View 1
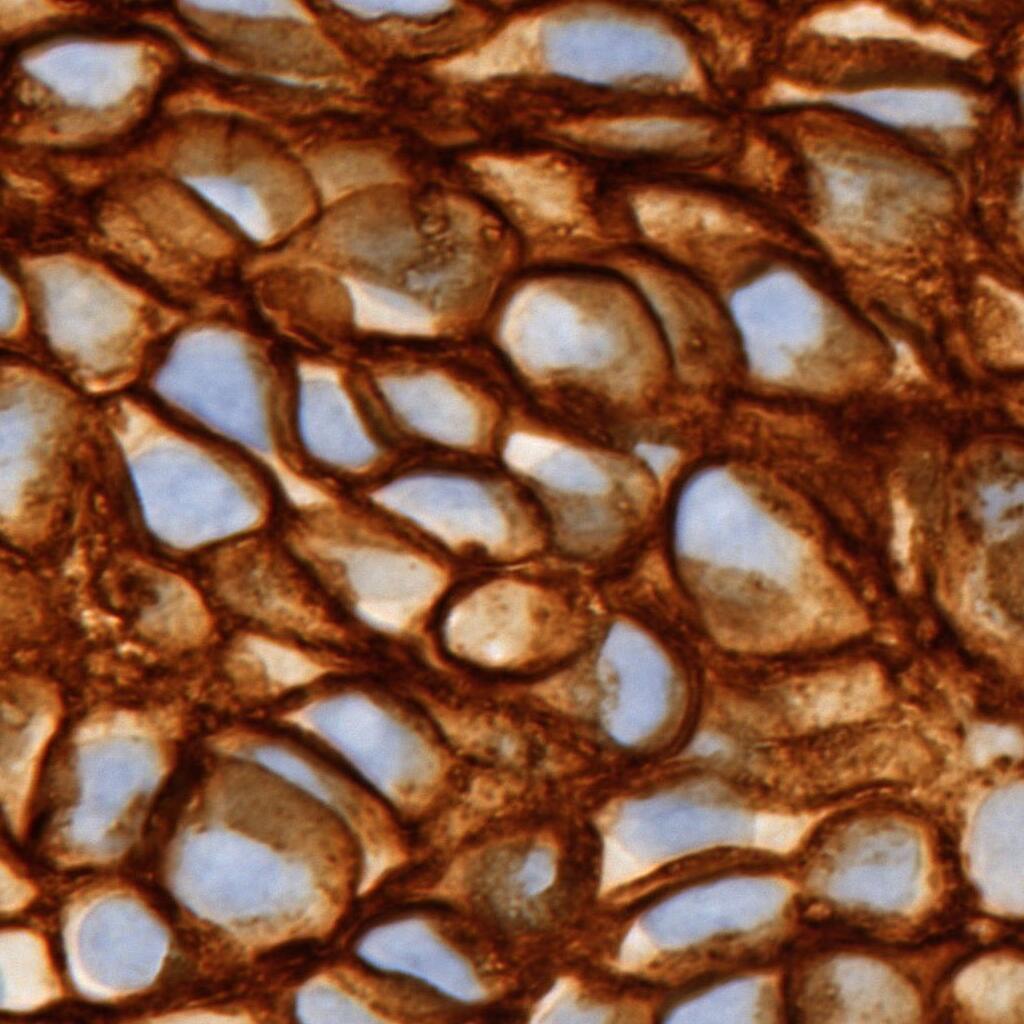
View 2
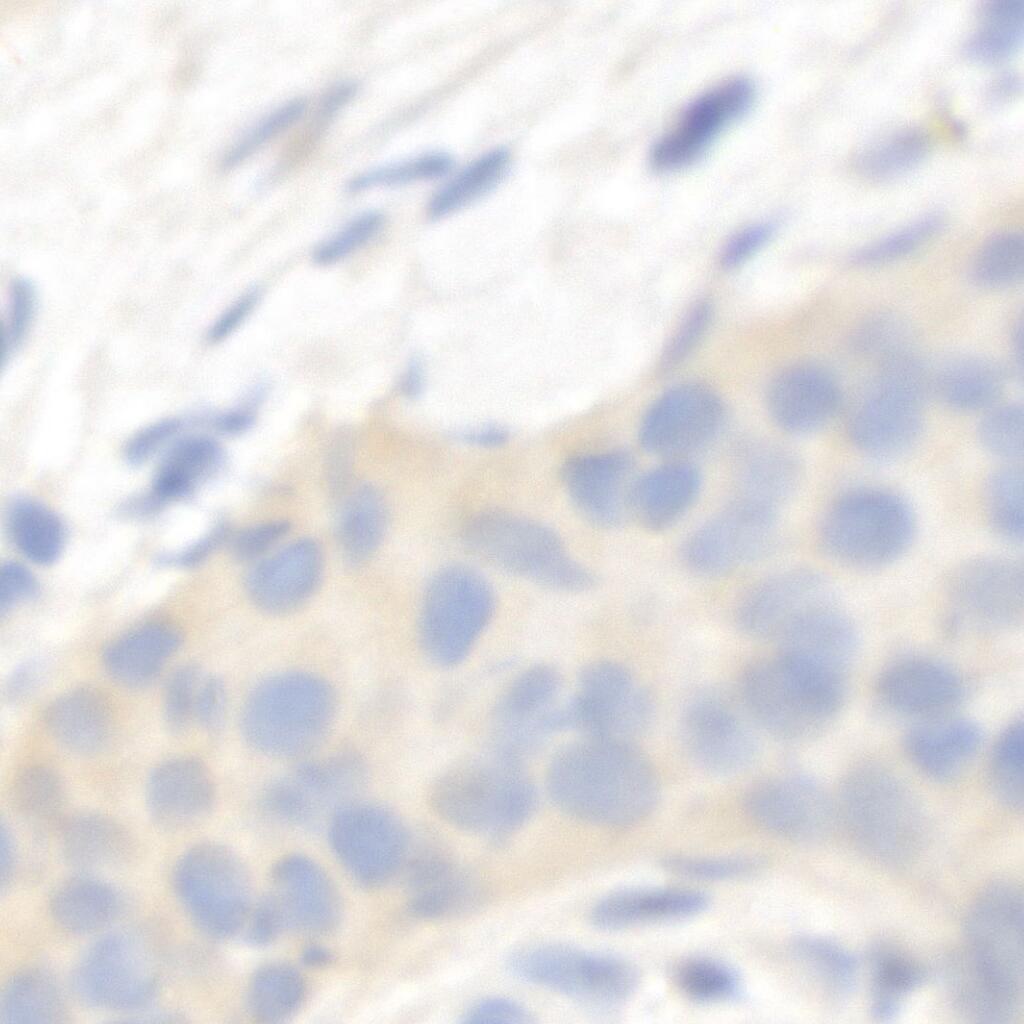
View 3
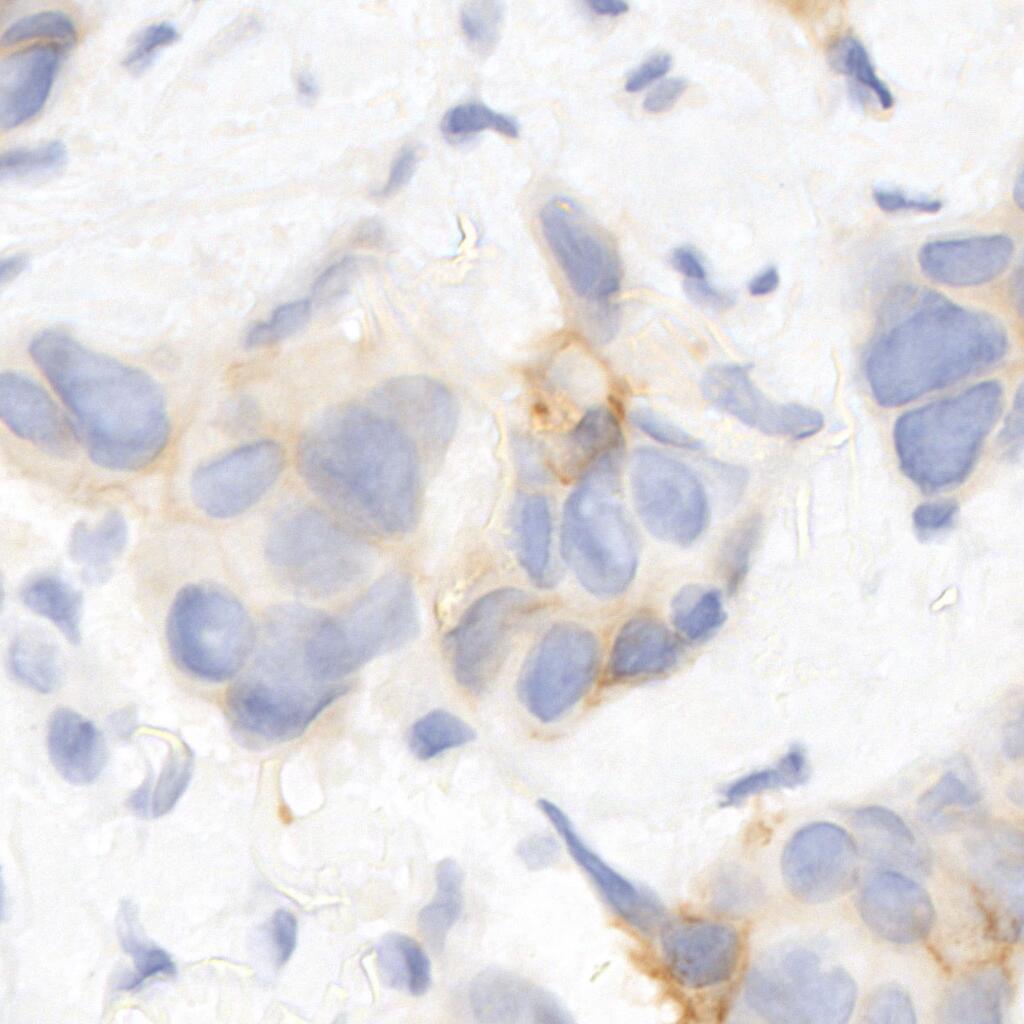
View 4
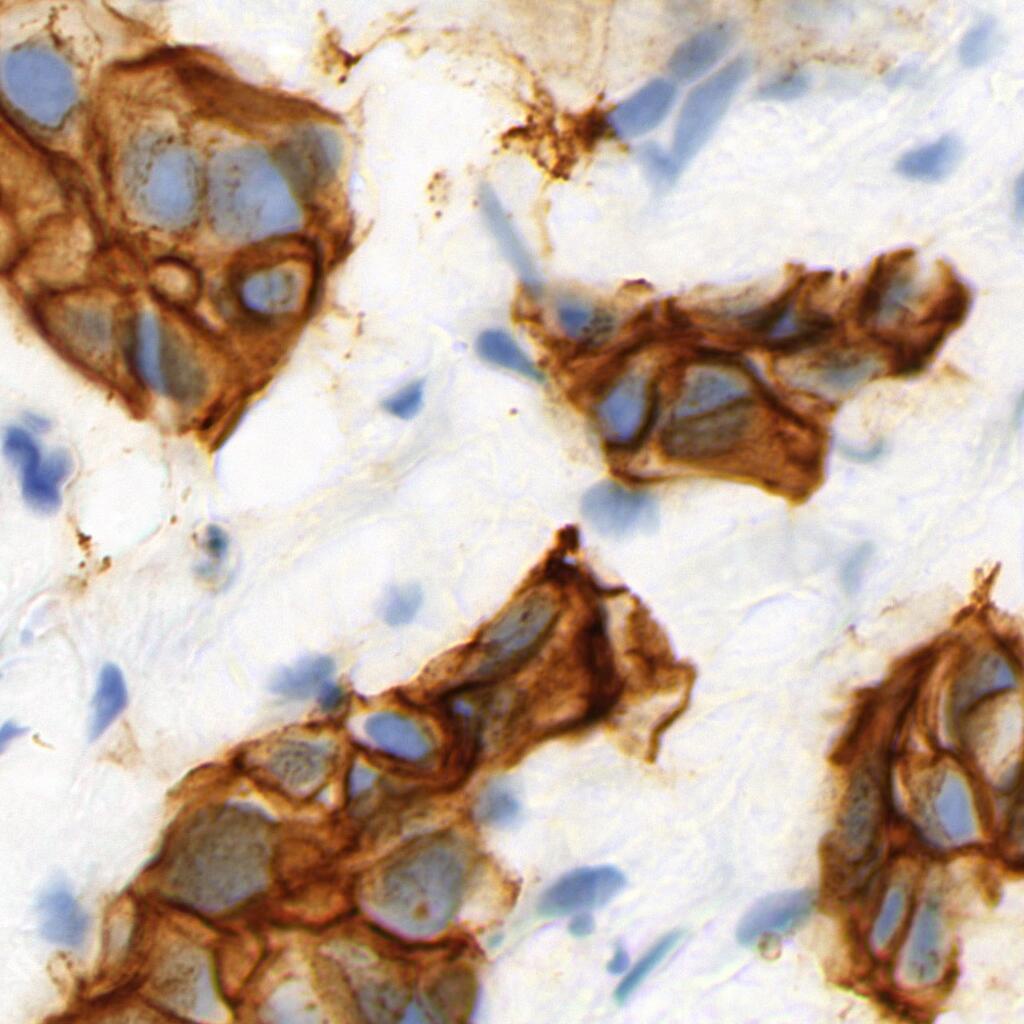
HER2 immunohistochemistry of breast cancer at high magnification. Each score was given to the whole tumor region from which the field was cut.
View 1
Region's HER2 IHC score: 3+ (positive).
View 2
The region is negative for HER2 by immunohistochemistry (score 0).
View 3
Region's HER2 IHC score: 1+ (negative).
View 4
IHC score of the tumor region: 3+, positive. This score means intense, complete circumferential membrane staining in over 10% of tumor cells.